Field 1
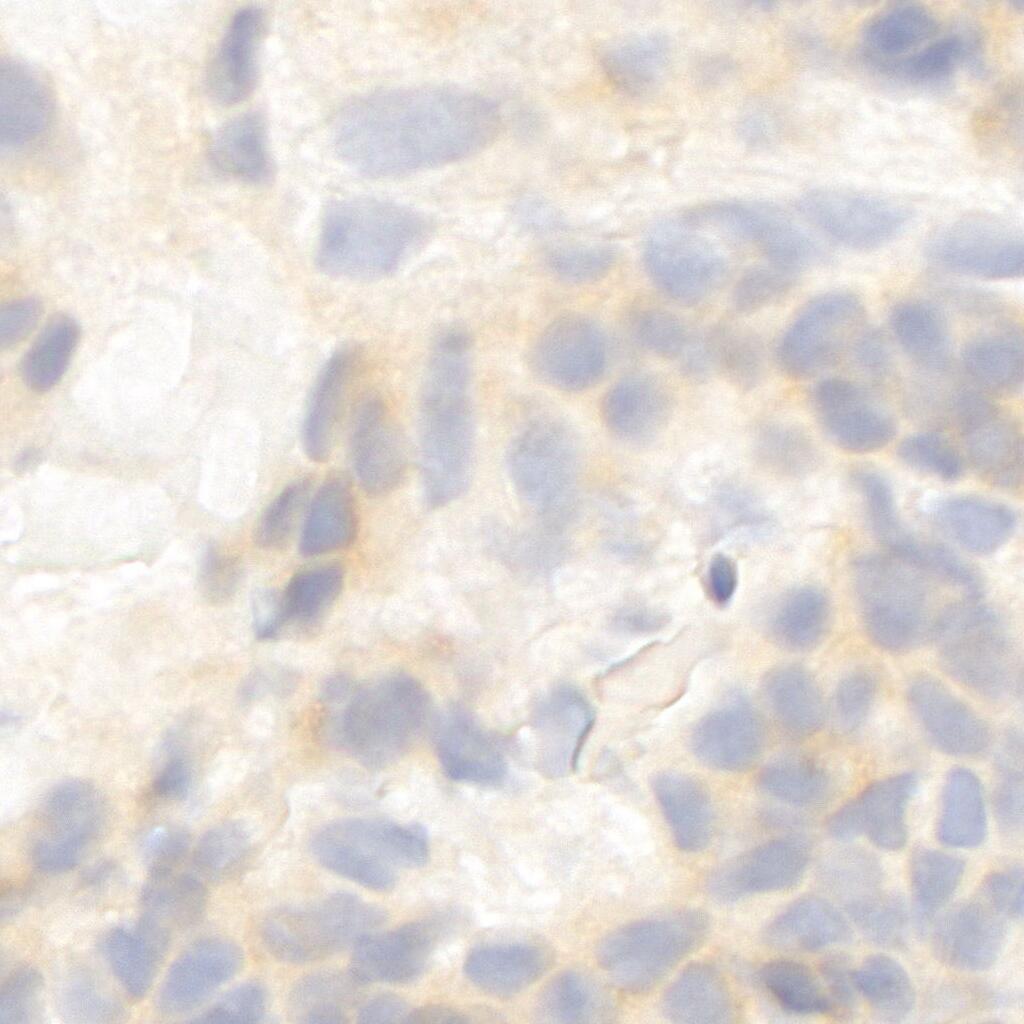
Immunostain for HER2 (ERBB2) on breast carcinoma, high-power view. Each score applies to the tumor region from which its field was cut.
{"region_her2_score": "0", "interpretation": "negative"}
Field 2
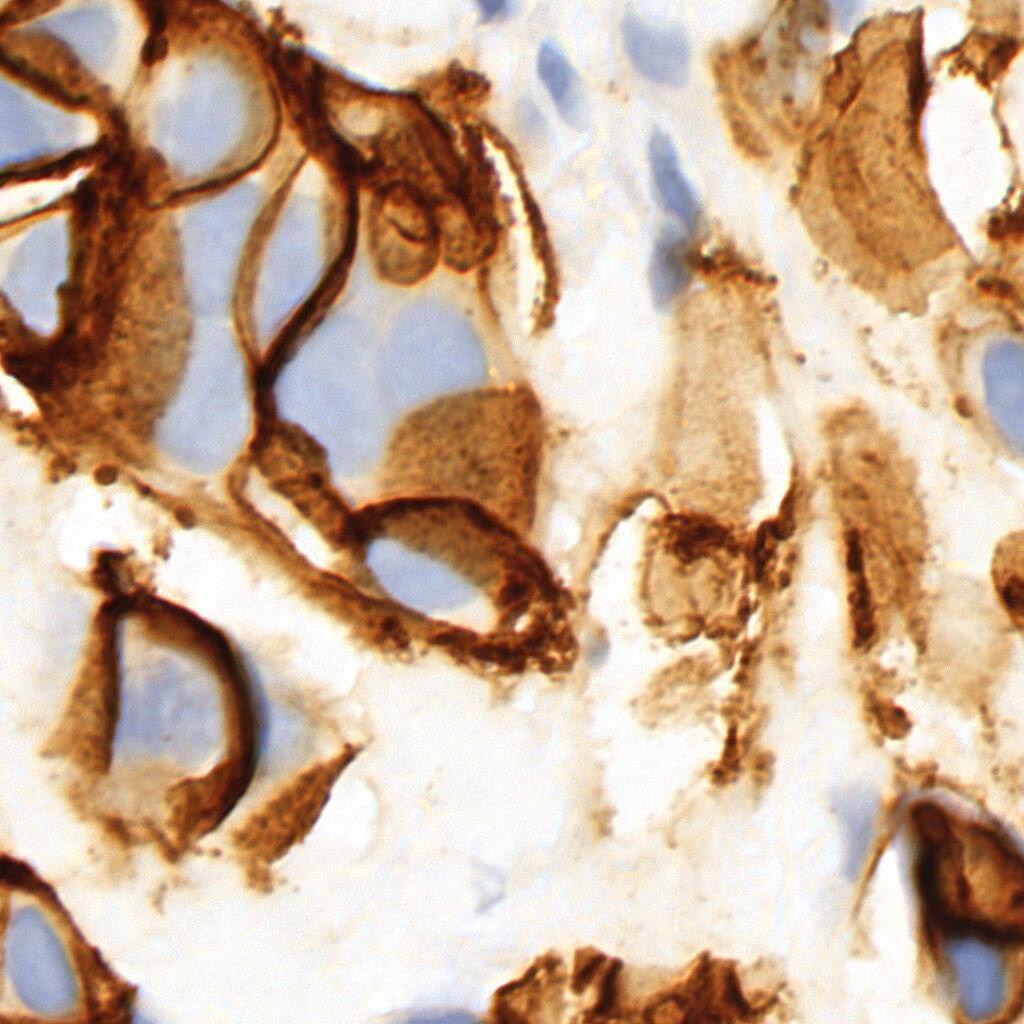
{"region_her2_ihc_score": "3+", "interpretation": "positive"}
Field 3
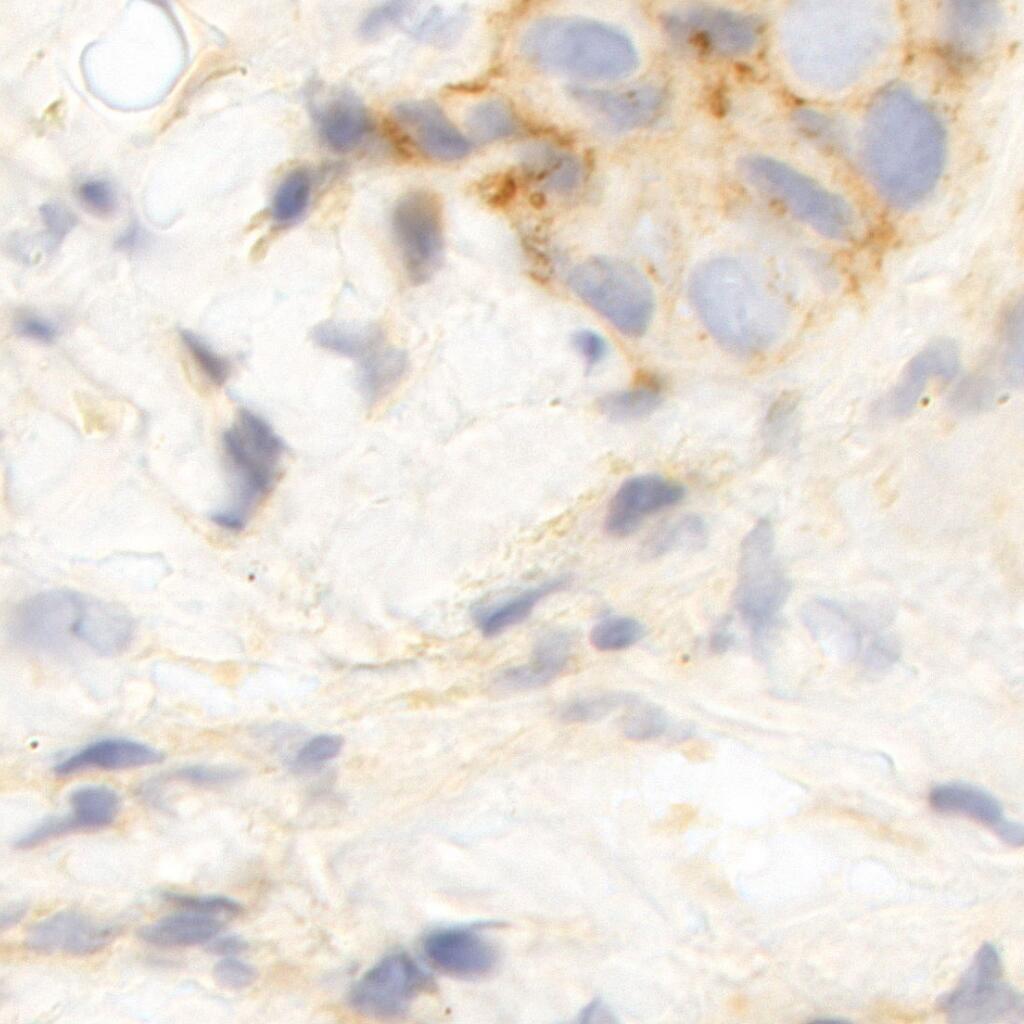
{"region_her2_ihc_score": "1+", "interpretation": "negative"}